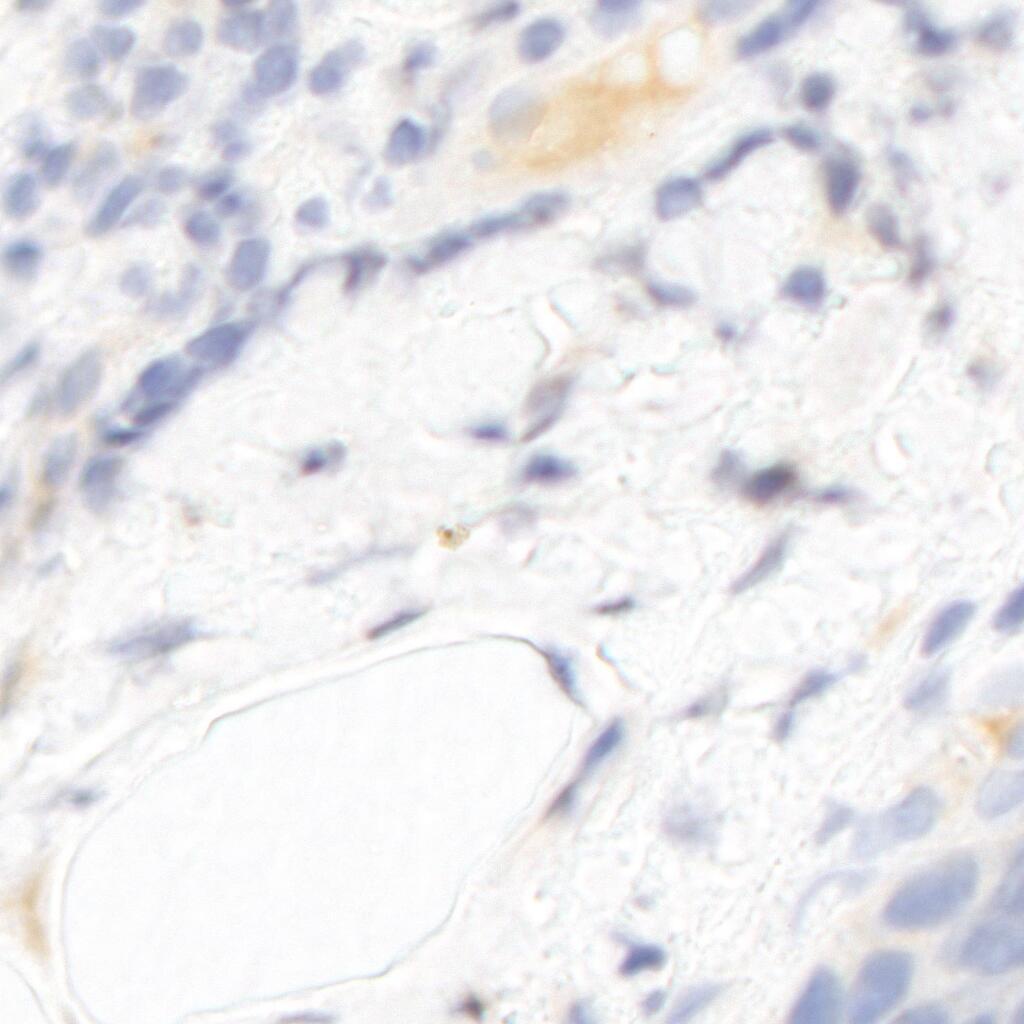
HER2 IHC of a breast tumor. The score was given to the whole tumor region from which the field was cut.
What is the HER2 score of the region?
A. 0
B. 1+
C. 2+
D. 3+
A. 0